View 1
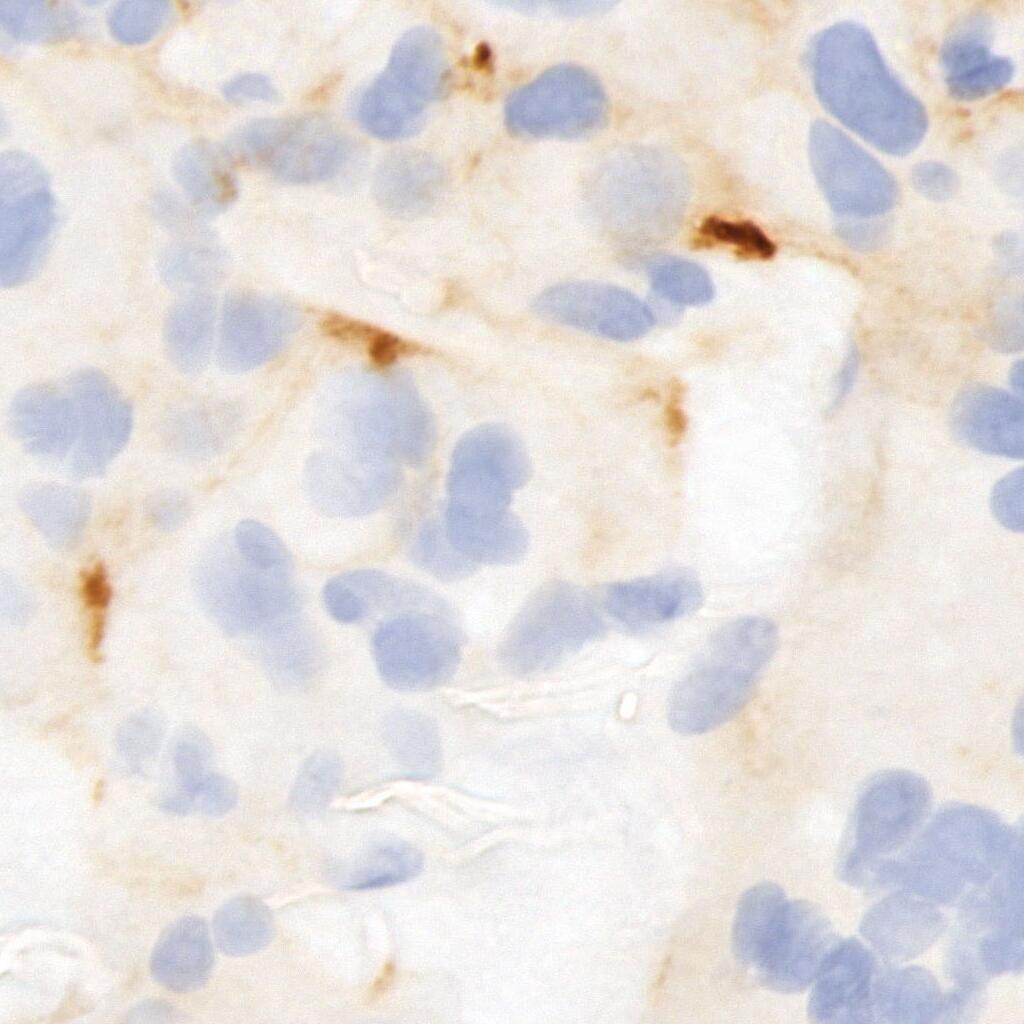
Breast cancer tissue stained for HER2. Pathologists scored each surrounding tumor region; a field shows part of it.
{"region_her2_score": "1+", "interpretation": "negative"}
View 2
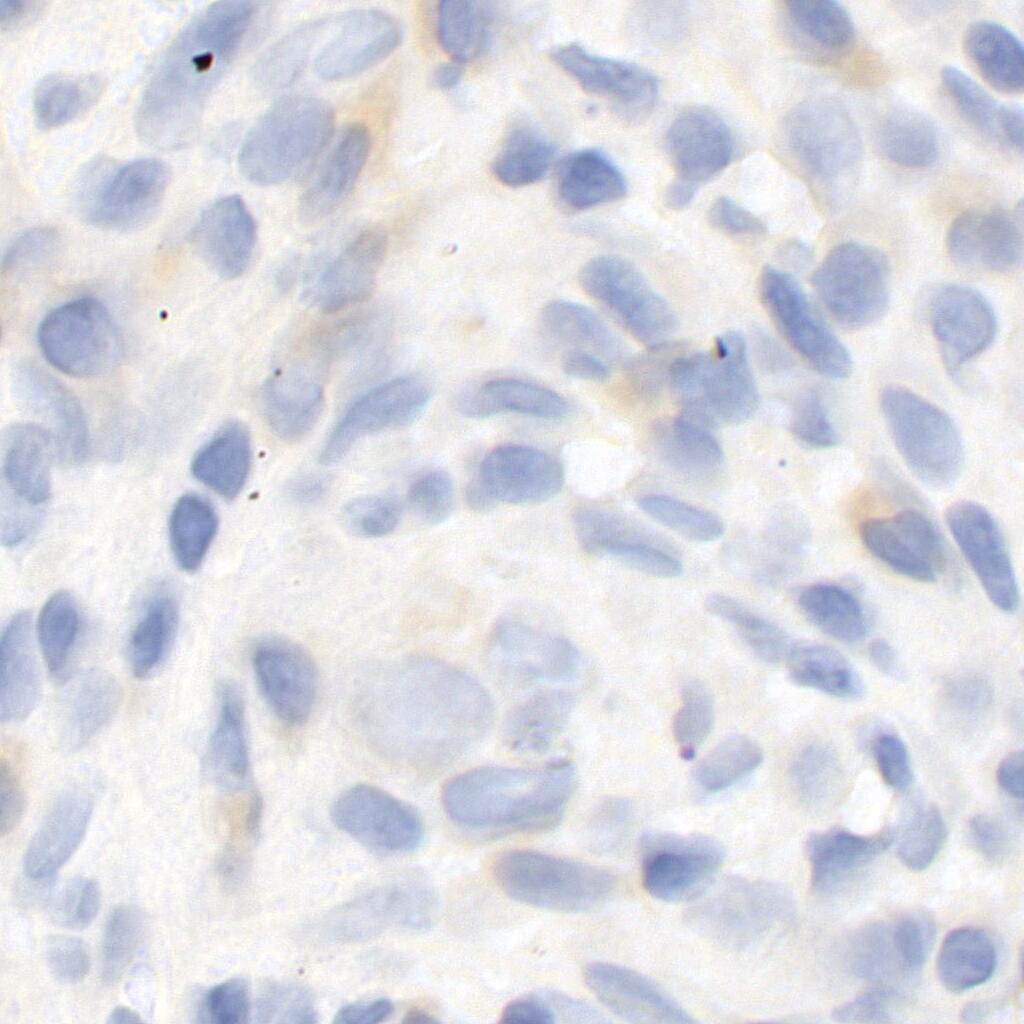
{"region_her2_ihc_score": "0", "interpretation": "negative"}